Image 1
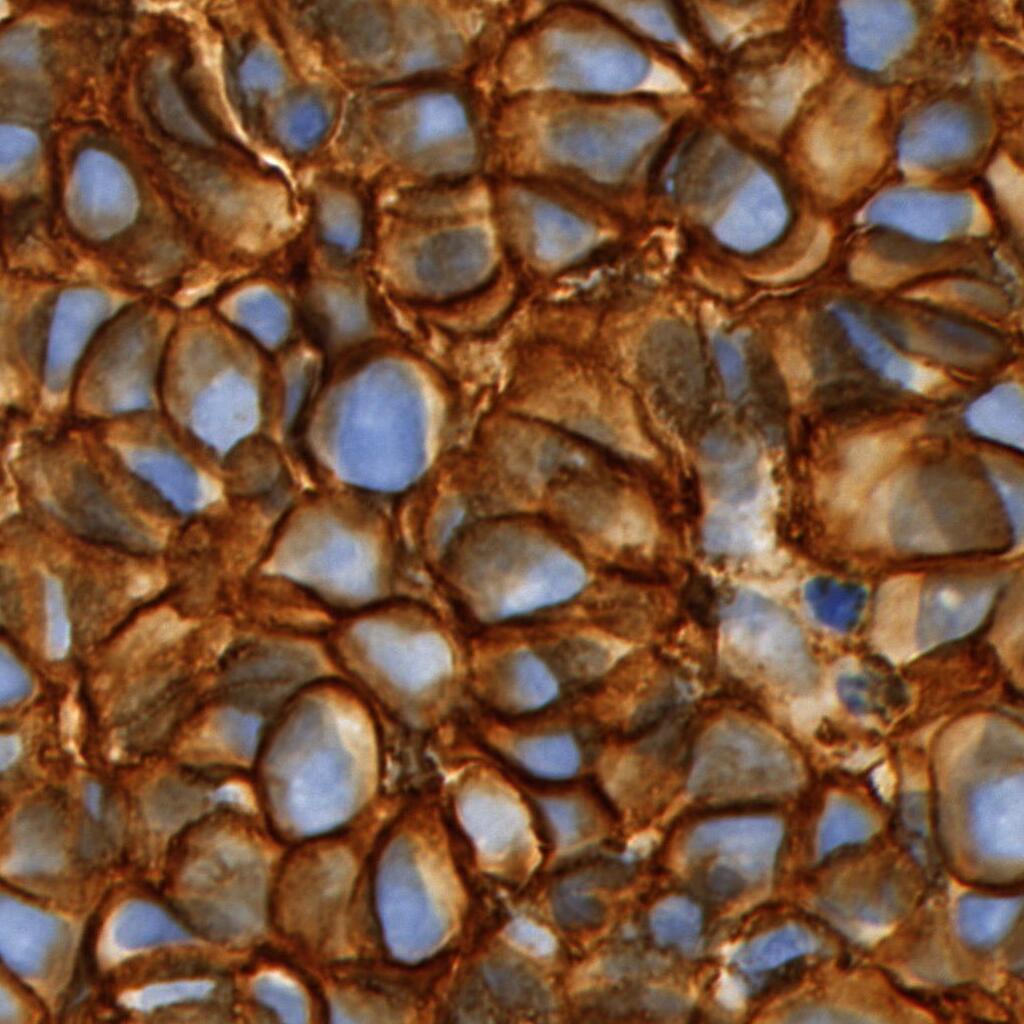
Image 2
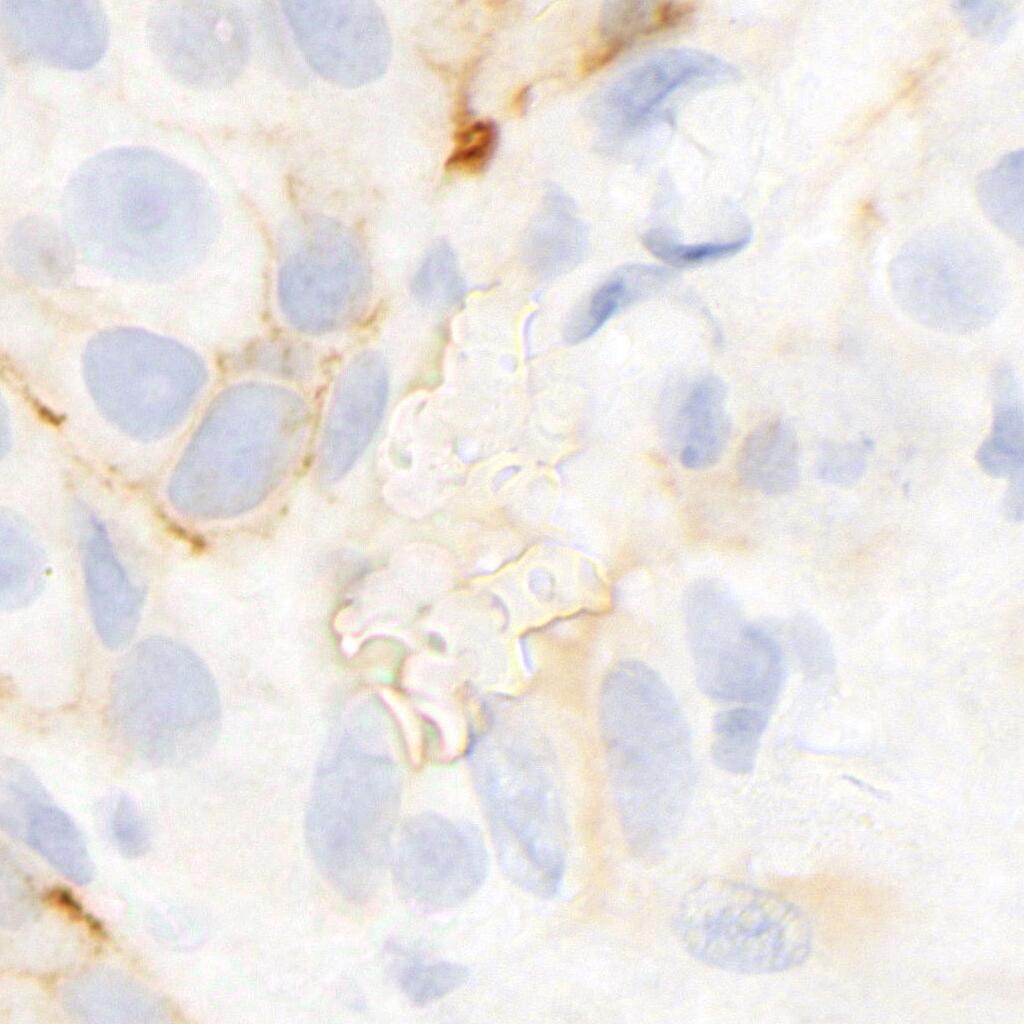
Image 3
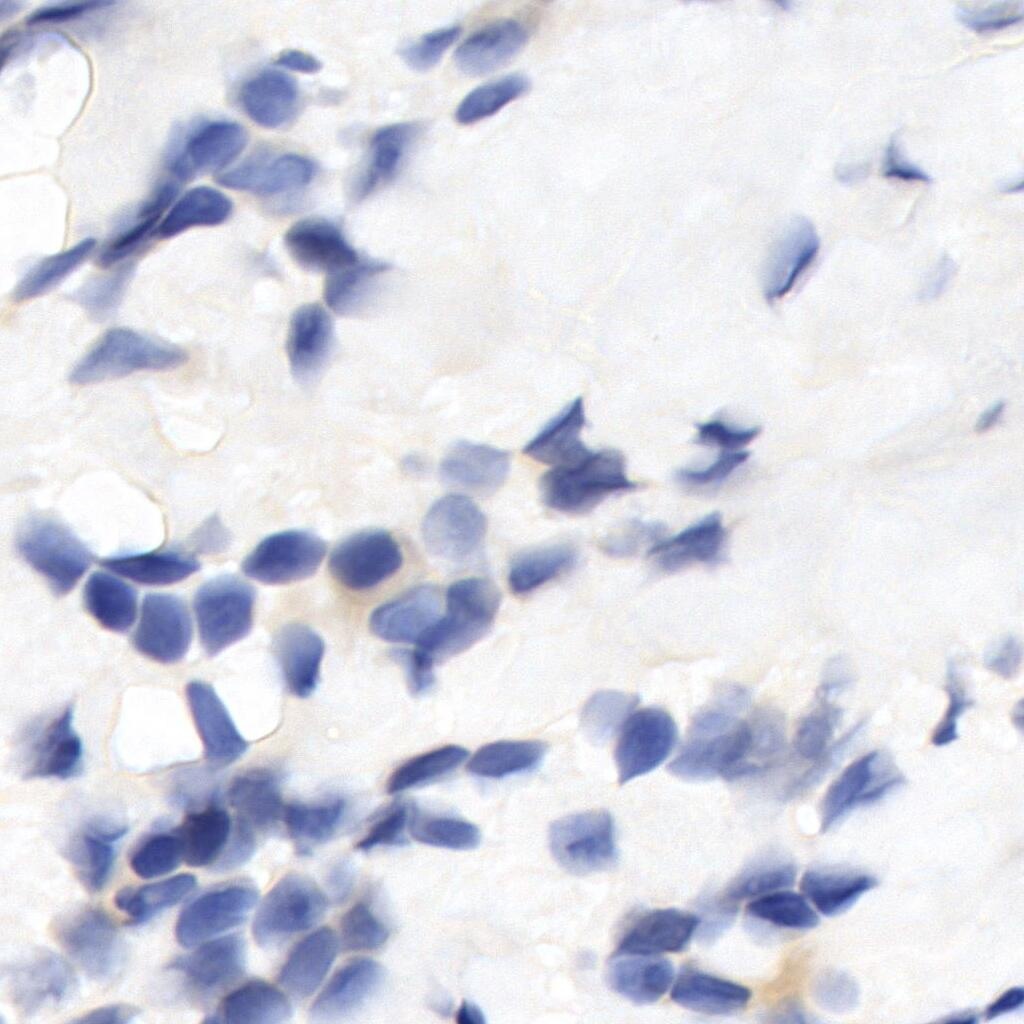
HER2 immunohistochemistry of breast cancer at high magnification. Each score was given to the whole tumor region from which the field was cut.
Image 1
HER2 score of the region: 3+
Interpretation: positive
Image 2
HER2 score of the region: 1+
Interpretation: negative
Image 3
Region's HER2 IHC score: 0
Interpretation: negative